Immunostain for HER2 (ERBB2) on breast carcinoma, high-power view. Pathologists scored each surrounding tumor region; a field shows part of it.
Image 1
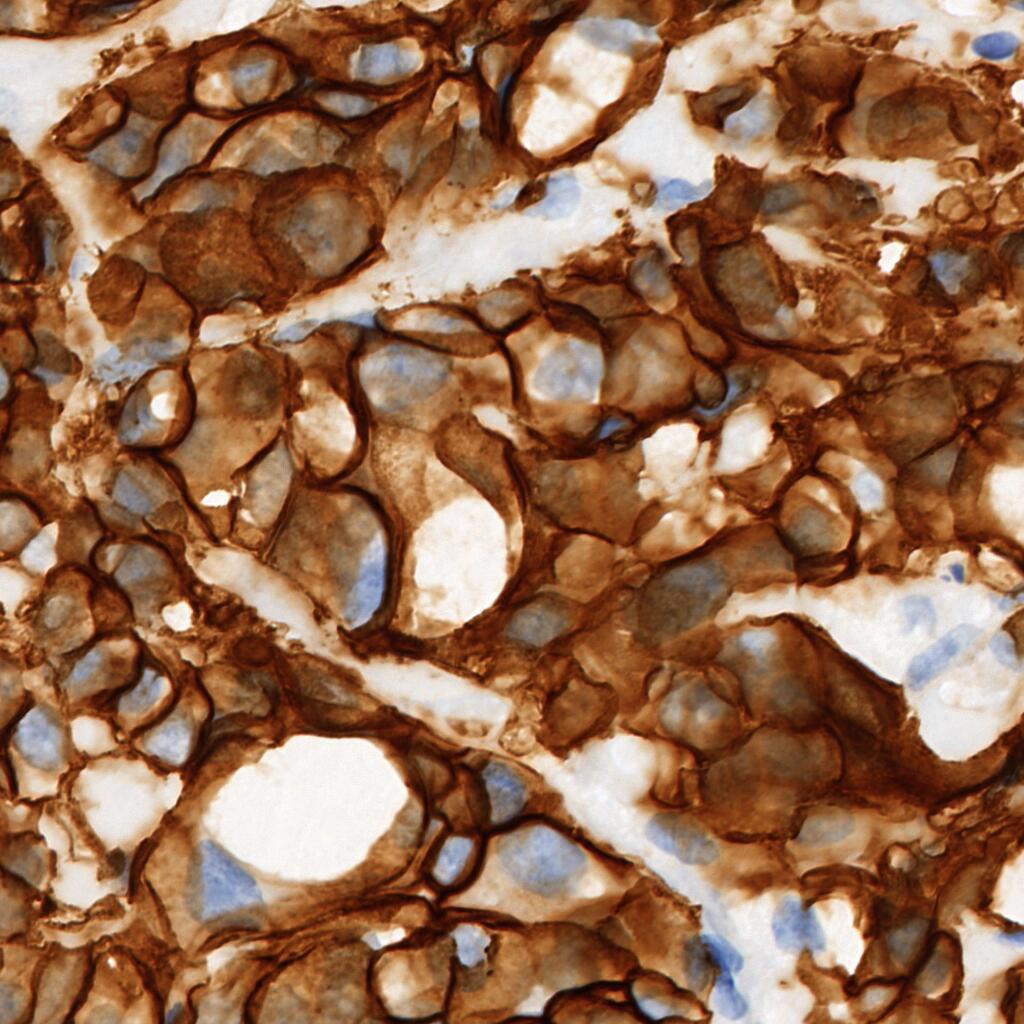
IHC score of the tumor region: 3+
Interpretation: positive
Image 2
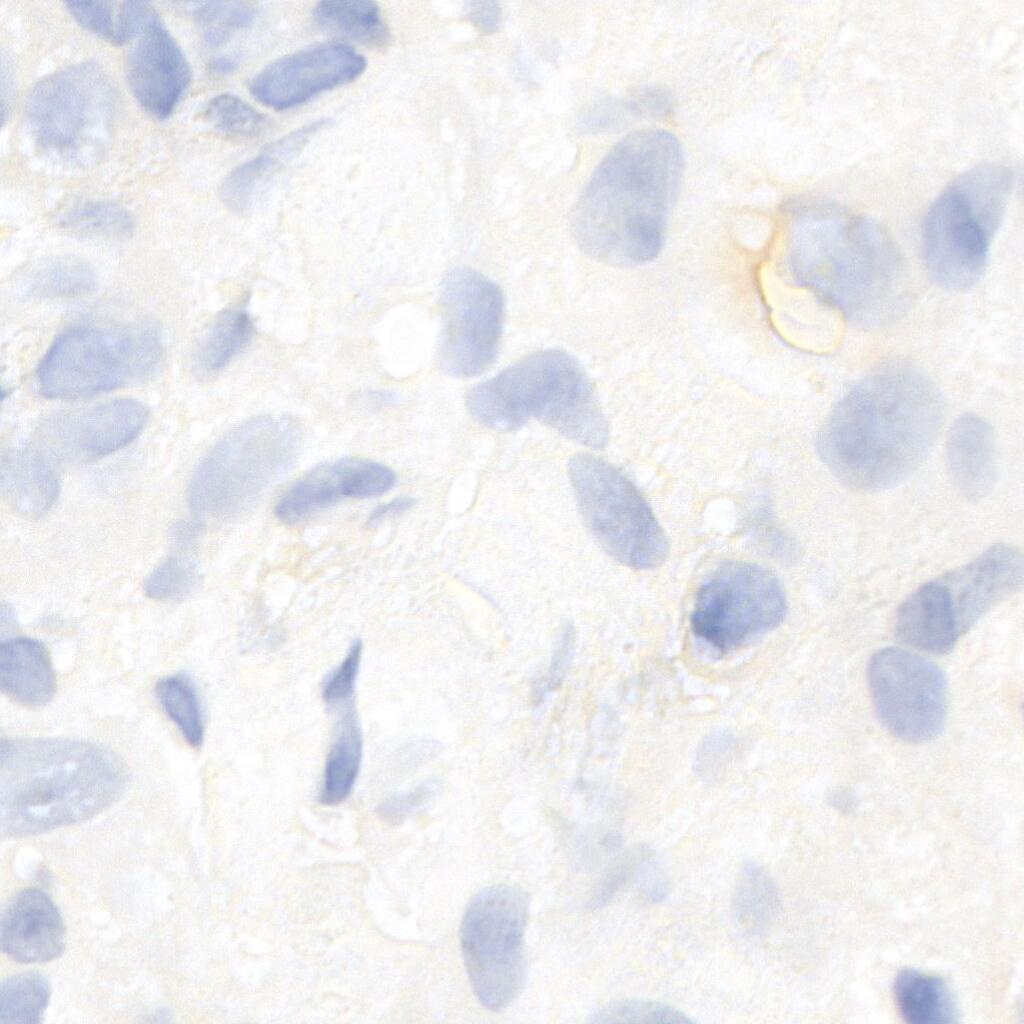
IHC score of the tumor region: 0
Interpretation: negative
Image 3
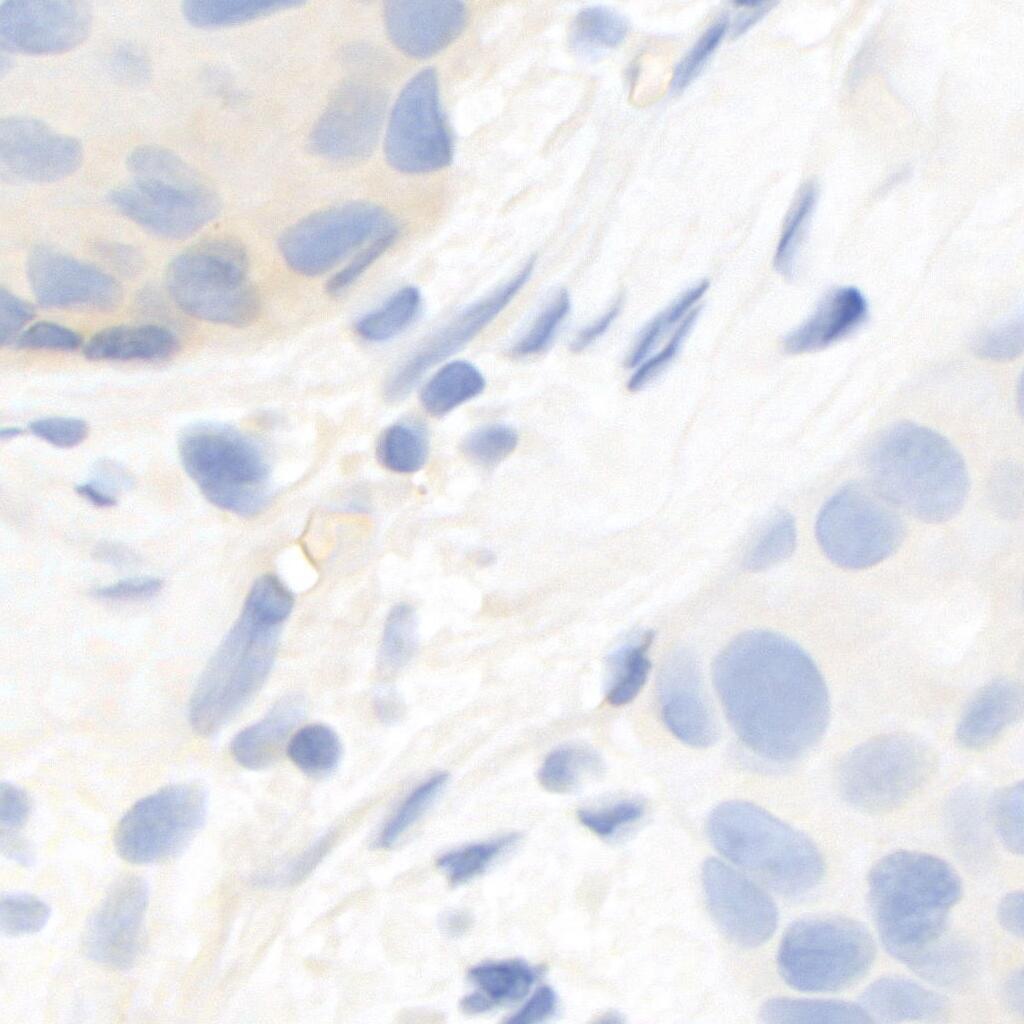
IHC score of the tumor region: 0
Interpretation: negative